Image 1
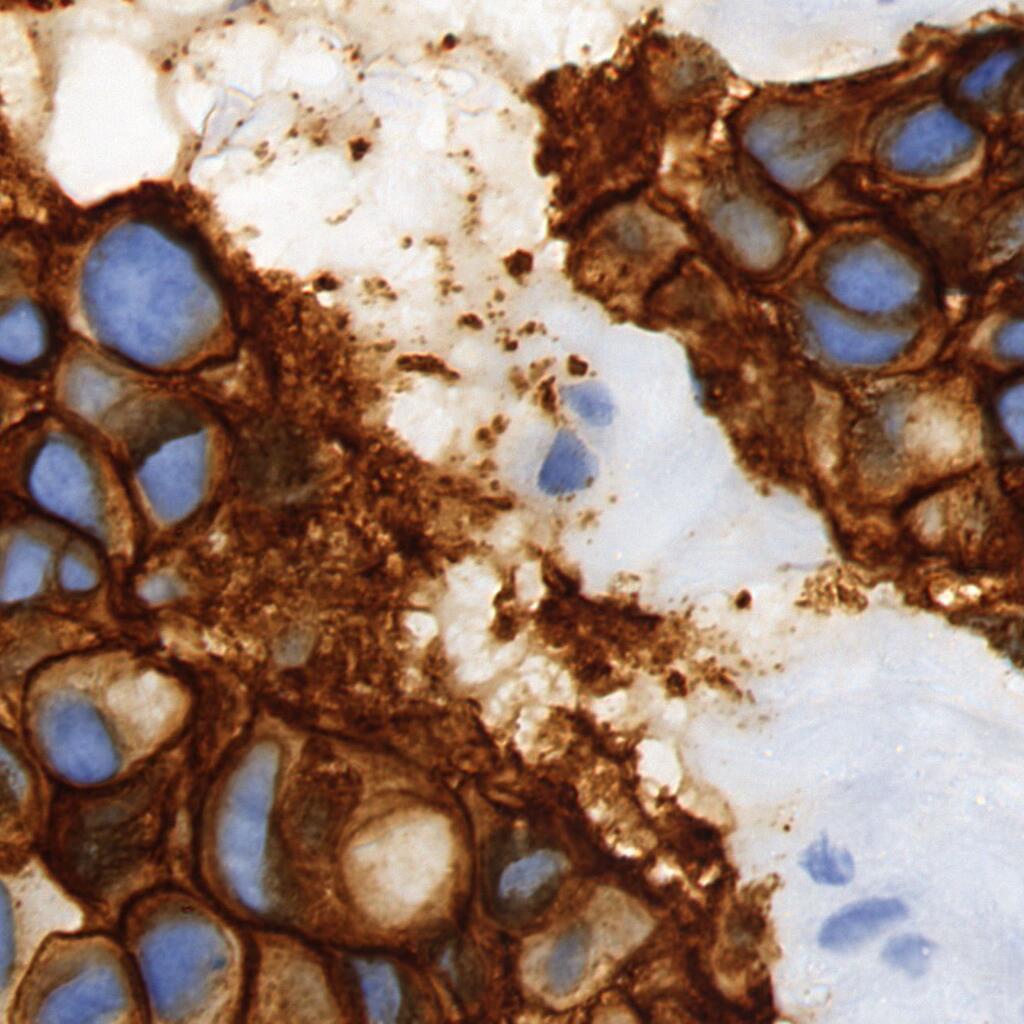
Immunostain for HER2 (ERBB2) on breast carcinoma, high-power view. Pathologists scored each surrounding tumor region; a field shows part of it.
IHC score of the tumor region: 3+, positive.
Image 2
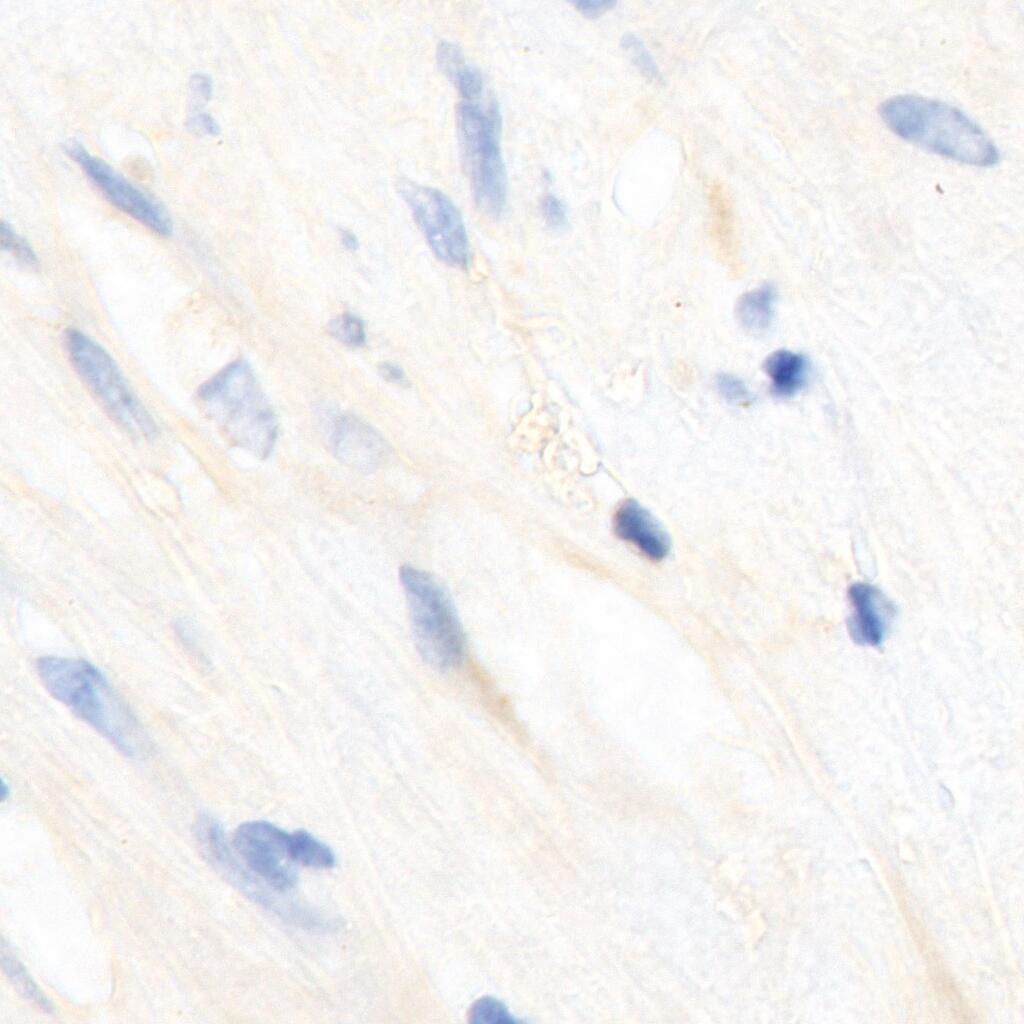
The region scores 0, which is negative.
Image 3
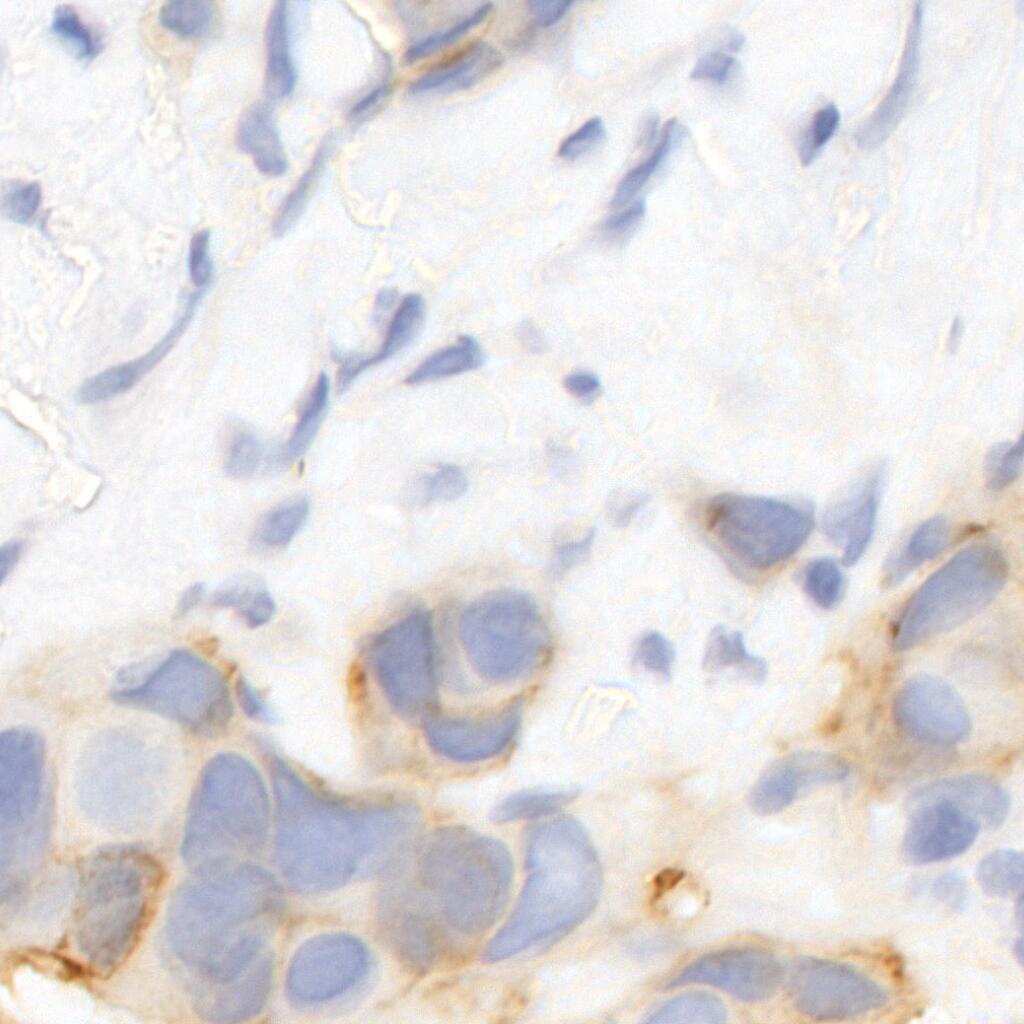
IHC score of the tumor region: 1+, negative.
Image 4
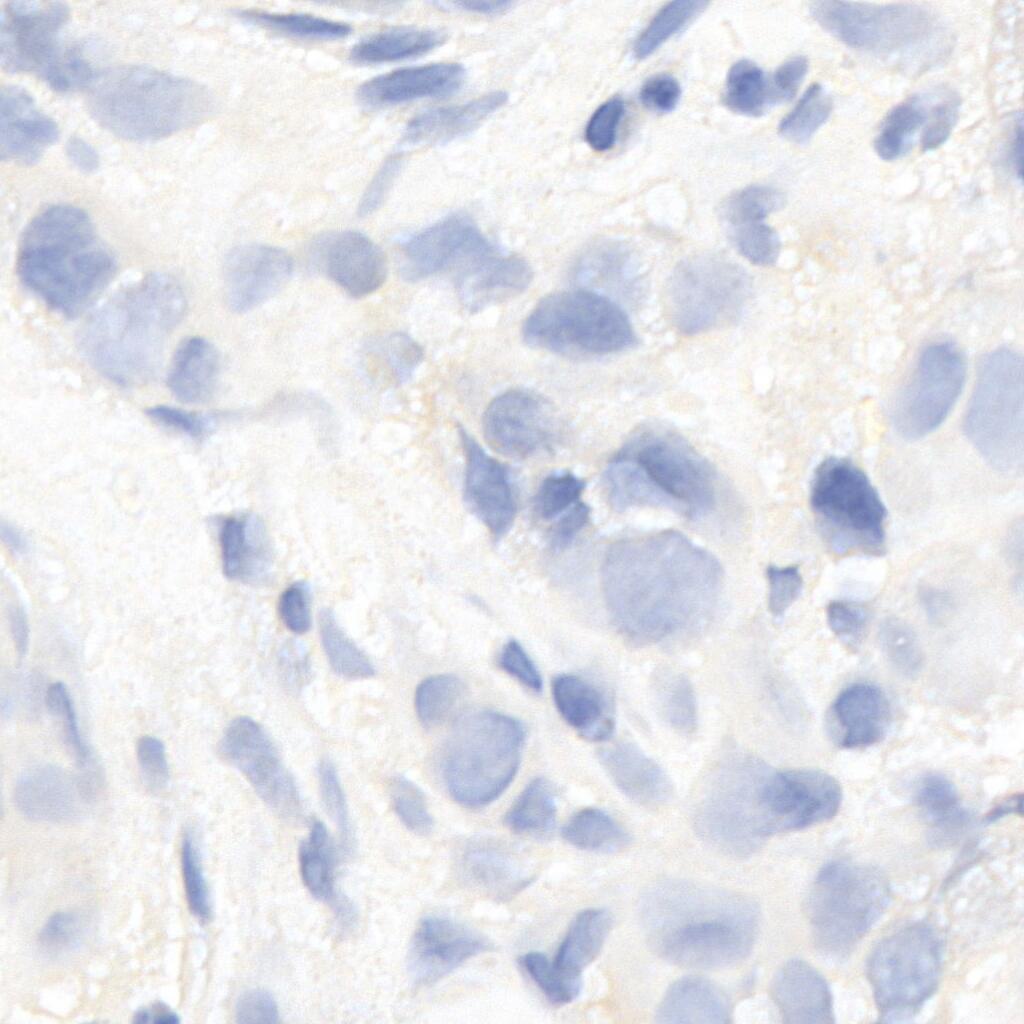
IHC score of the tumor region: 0, negative.